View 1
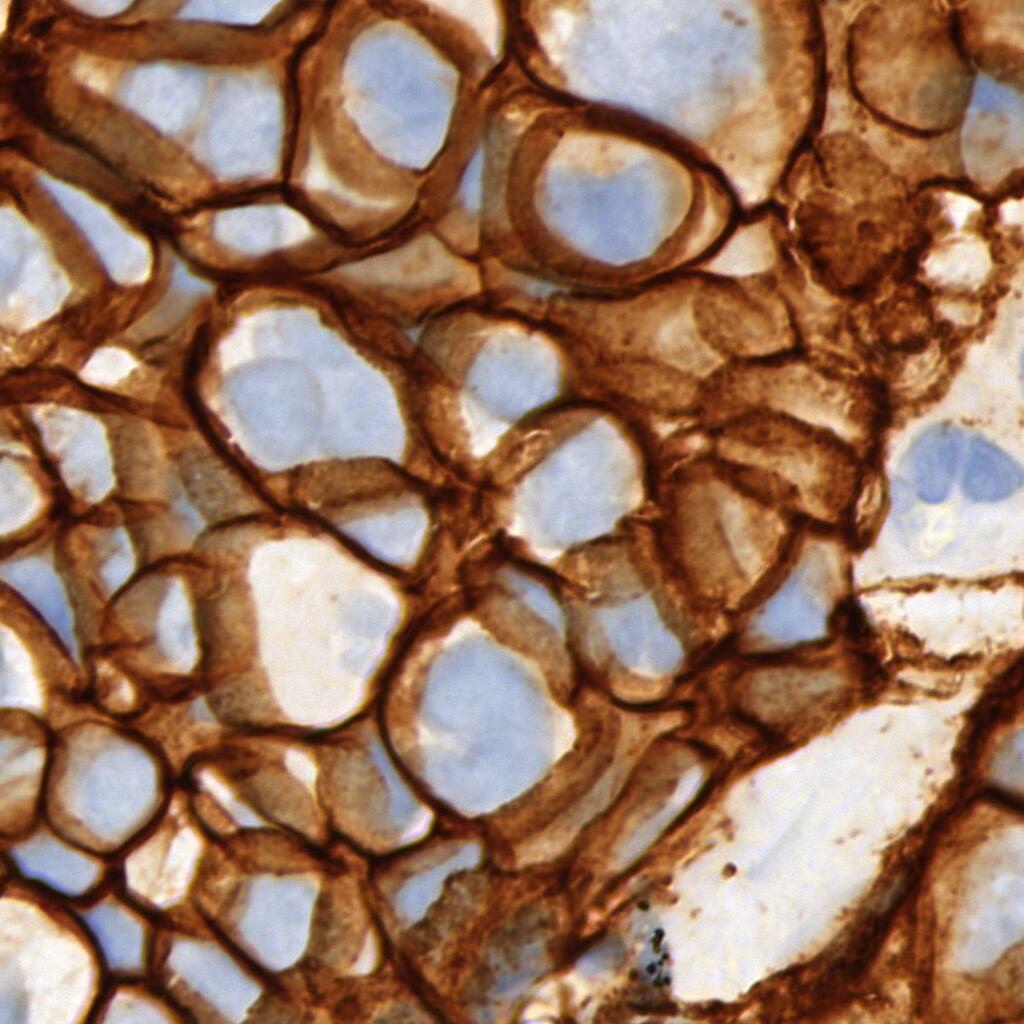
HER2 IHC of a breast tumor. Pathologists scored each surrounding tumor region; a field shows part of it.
HER2 score of the region: 3+, positive. This score means strong, complete circumferential membrane staining in more than 10% of tumor cells.
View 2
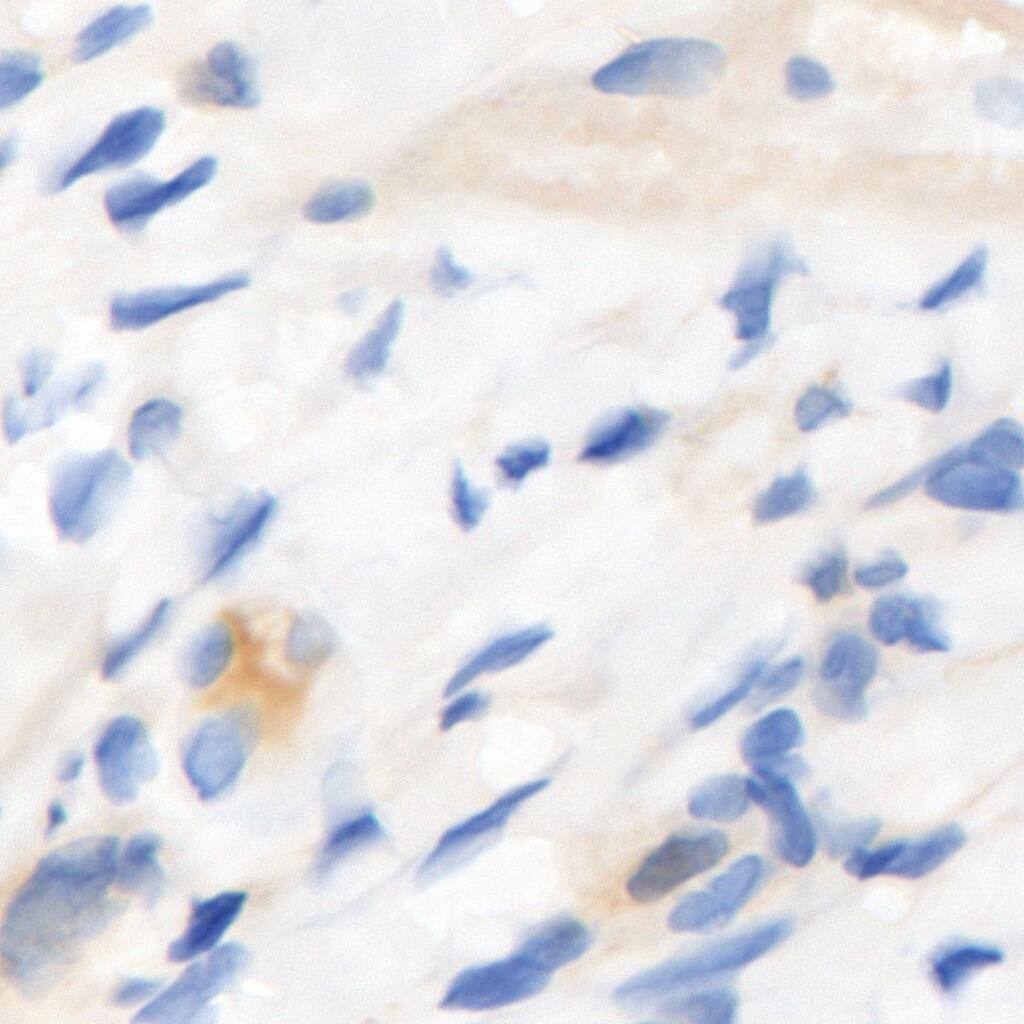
IHC score of the tumor region: 0, negative.